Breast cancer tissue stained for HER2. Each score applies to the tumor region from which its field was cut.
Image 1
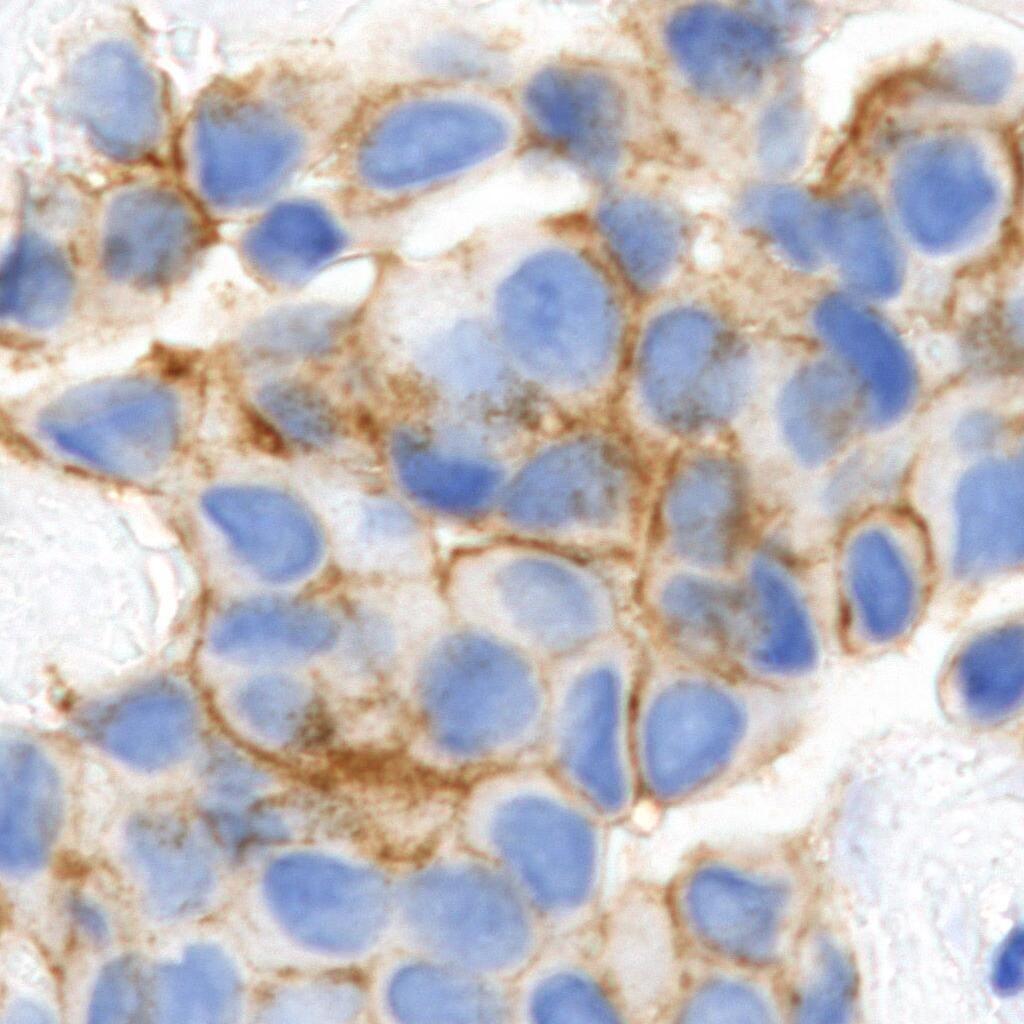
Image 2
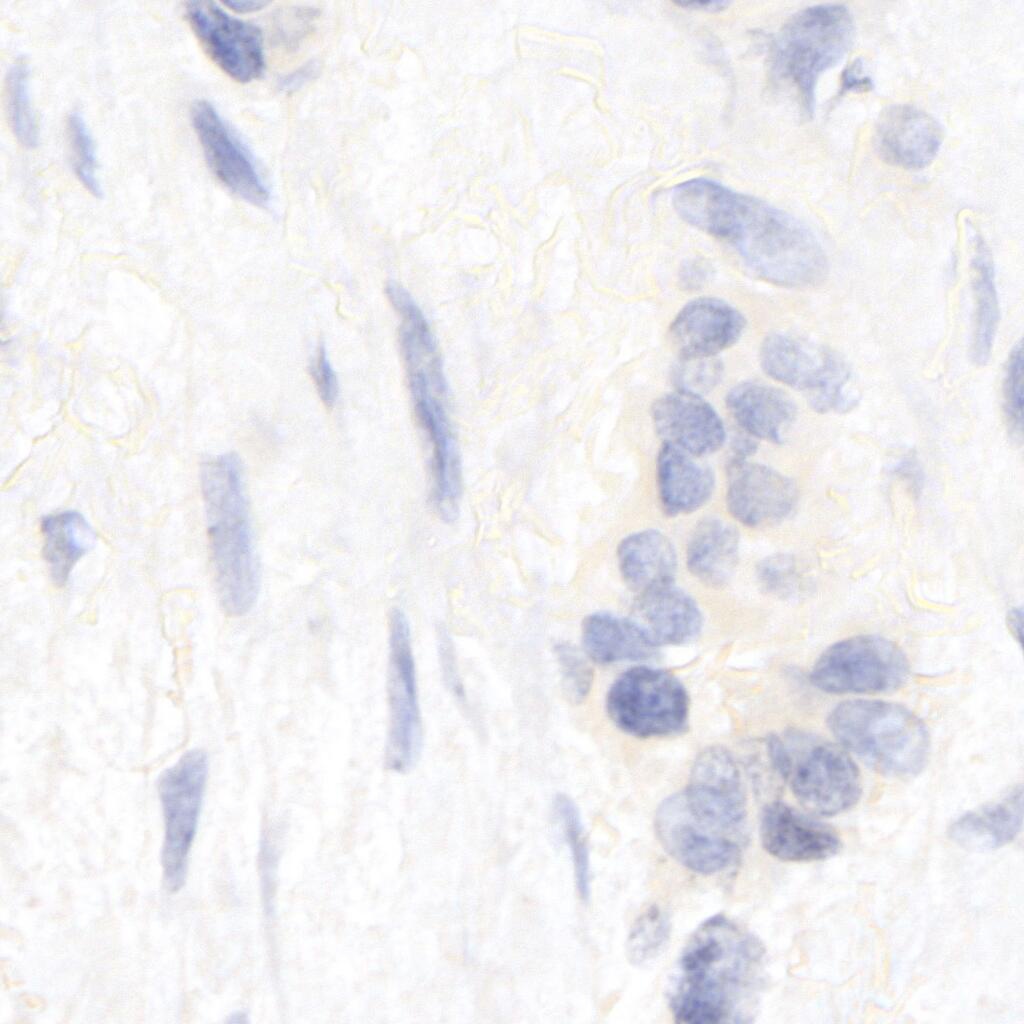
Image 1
The region scores 2+, a score defined as weak to moderate circumferential membrane staining in over 10% of tumor cells. The result is equivocal.
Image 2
The region is negative for HER2 by immunohistochemistry (score 0).